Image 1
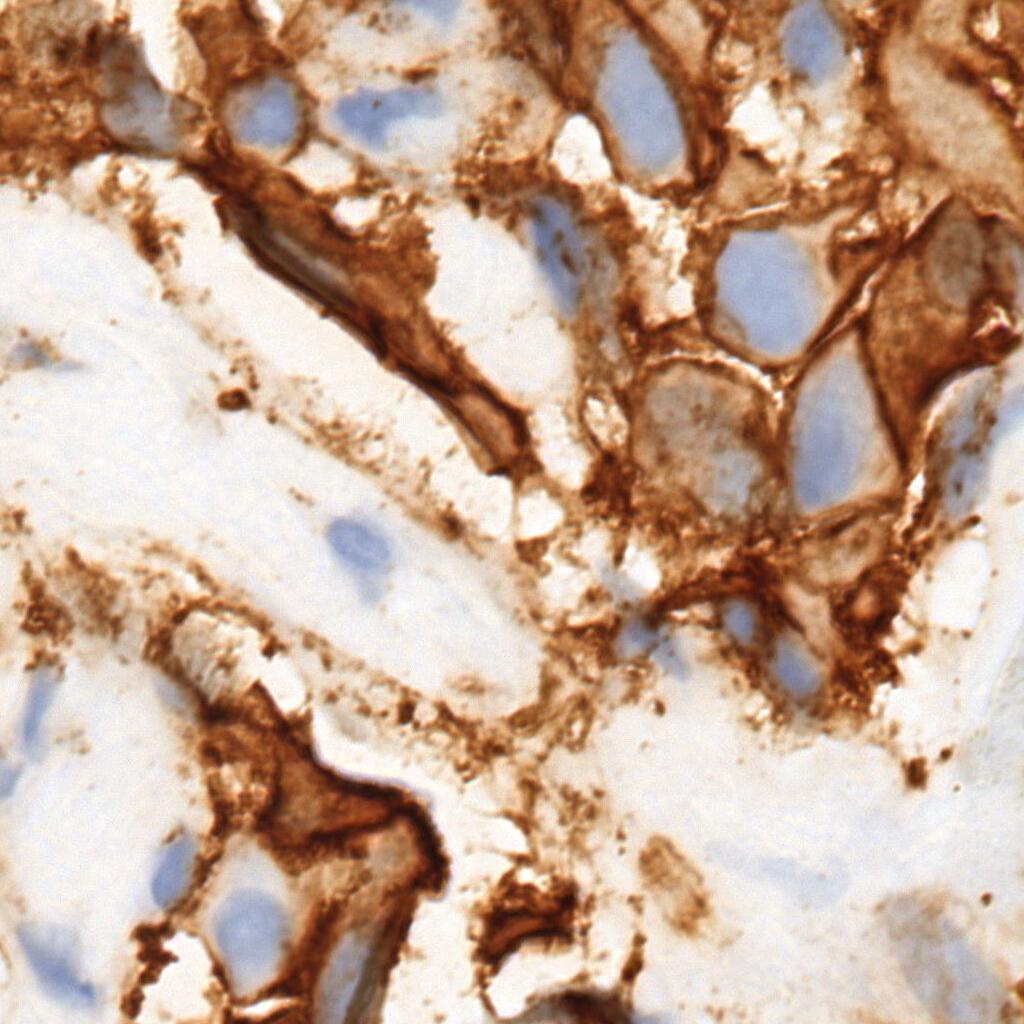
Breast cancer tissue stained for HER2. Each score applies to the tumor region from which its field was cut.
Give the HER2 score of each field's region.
HER2 score of the region: 3+ (positive).
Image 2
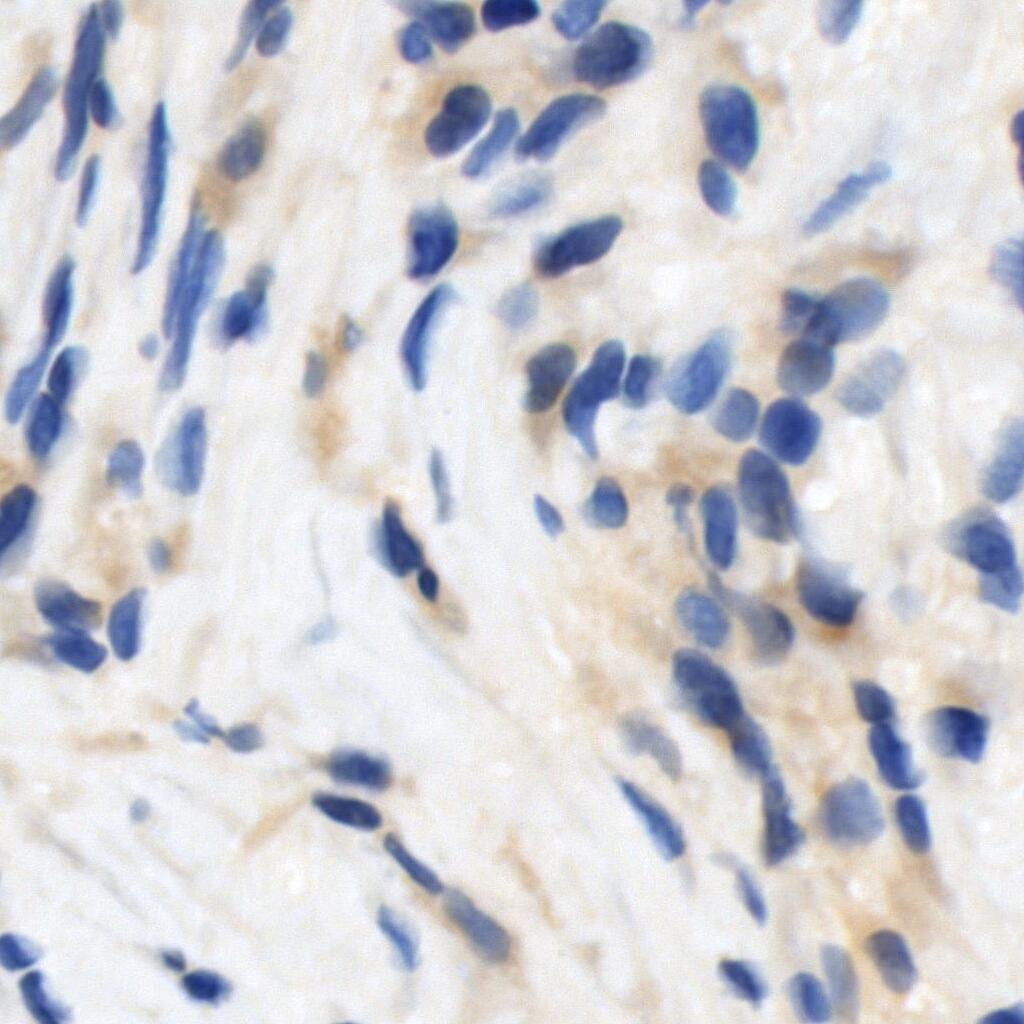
The region scores 0, which is negative.
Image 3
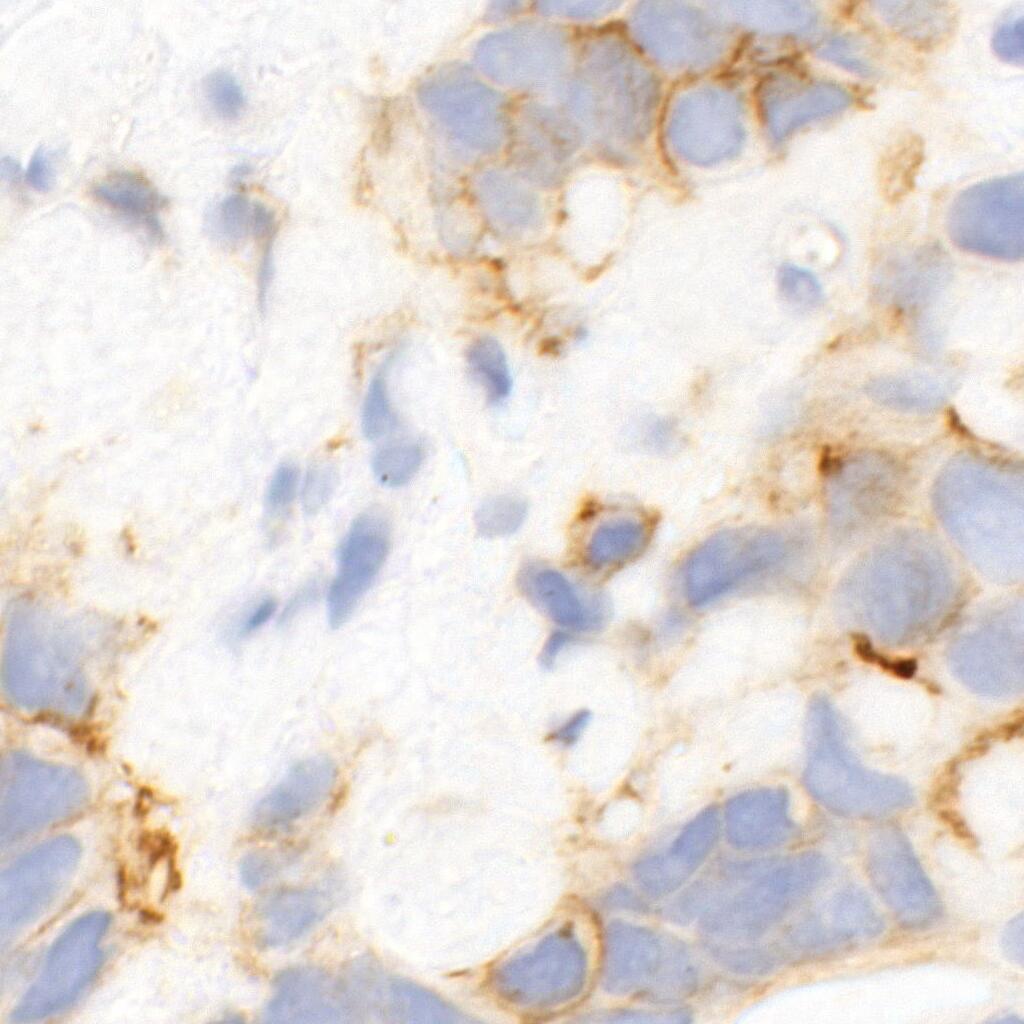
Region's HER2 IHC score: 1+ (negative).
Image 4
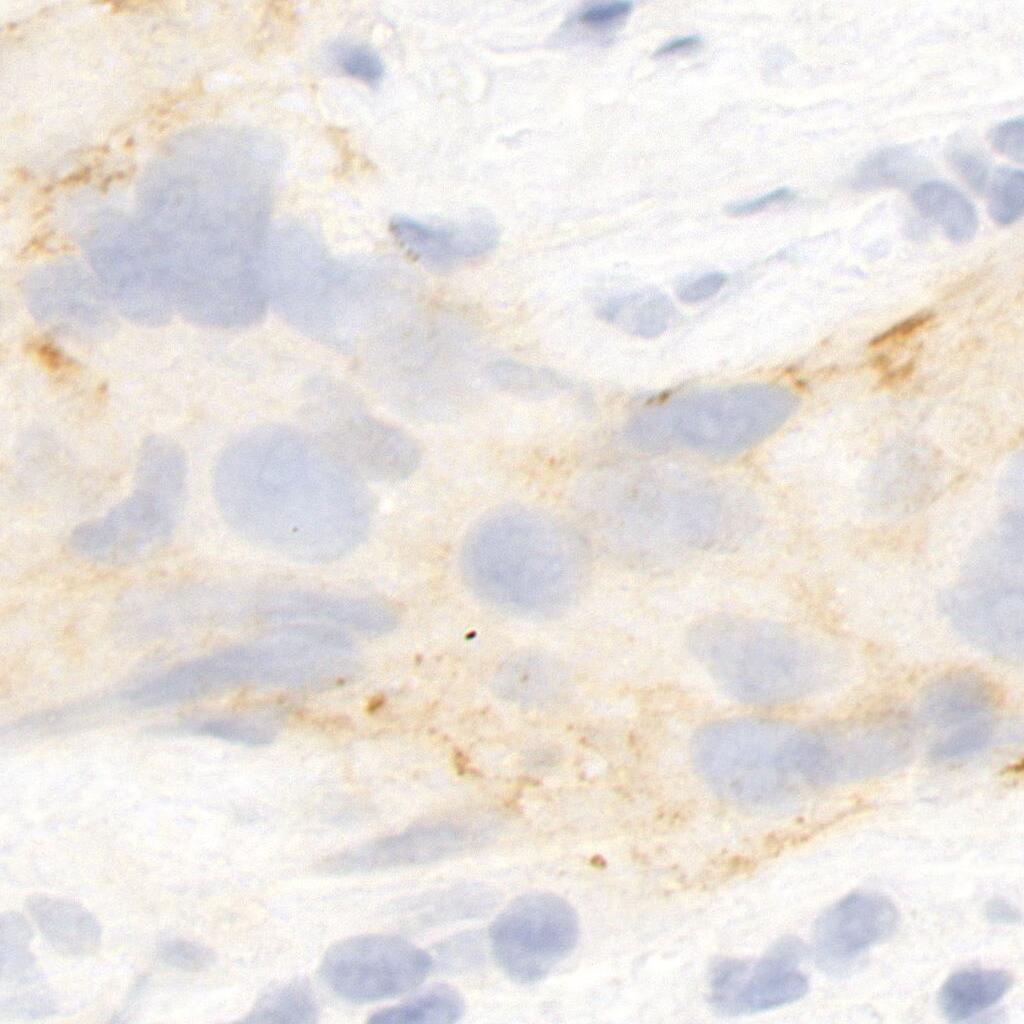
IHC score of the tumor region: 1+ (negative).